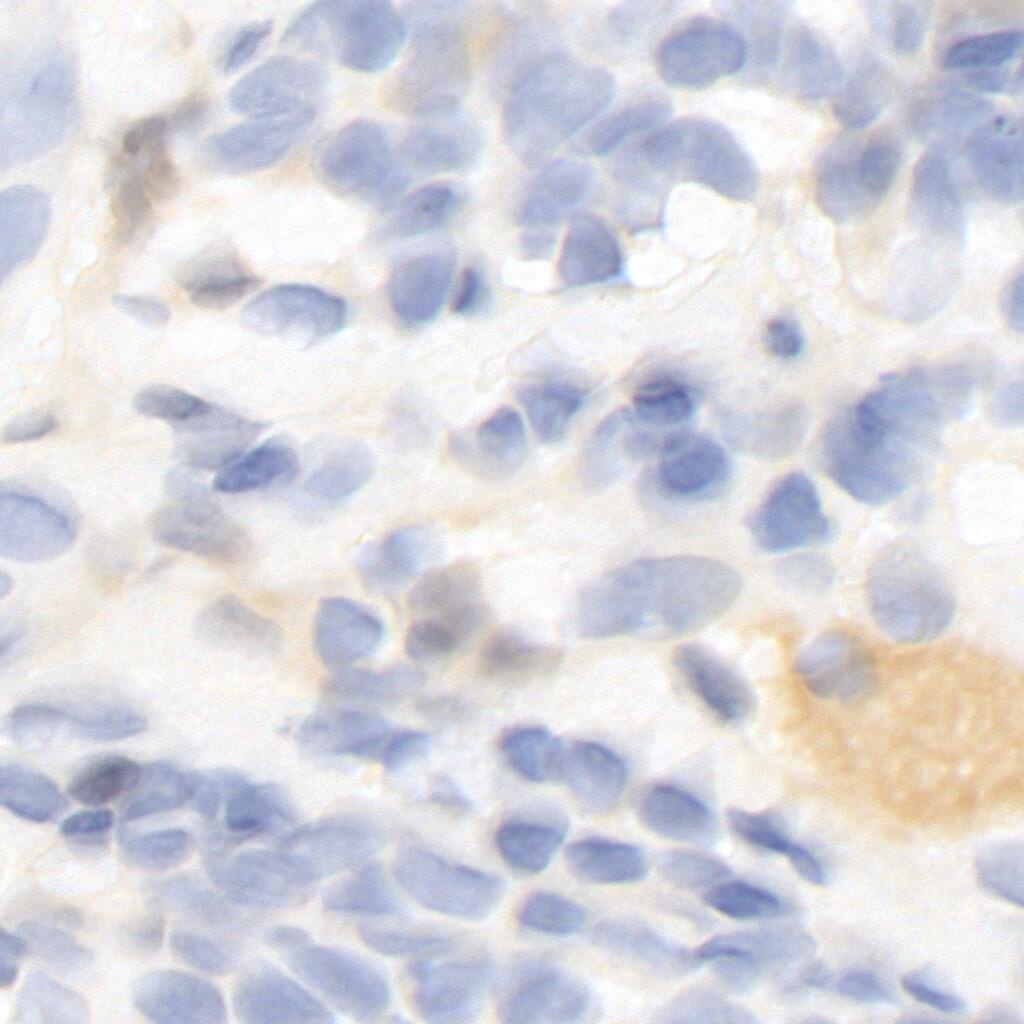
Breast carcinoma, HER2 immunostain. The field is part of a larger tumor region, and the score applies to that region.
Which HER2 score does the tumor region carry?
The region scores 0, which is negative.